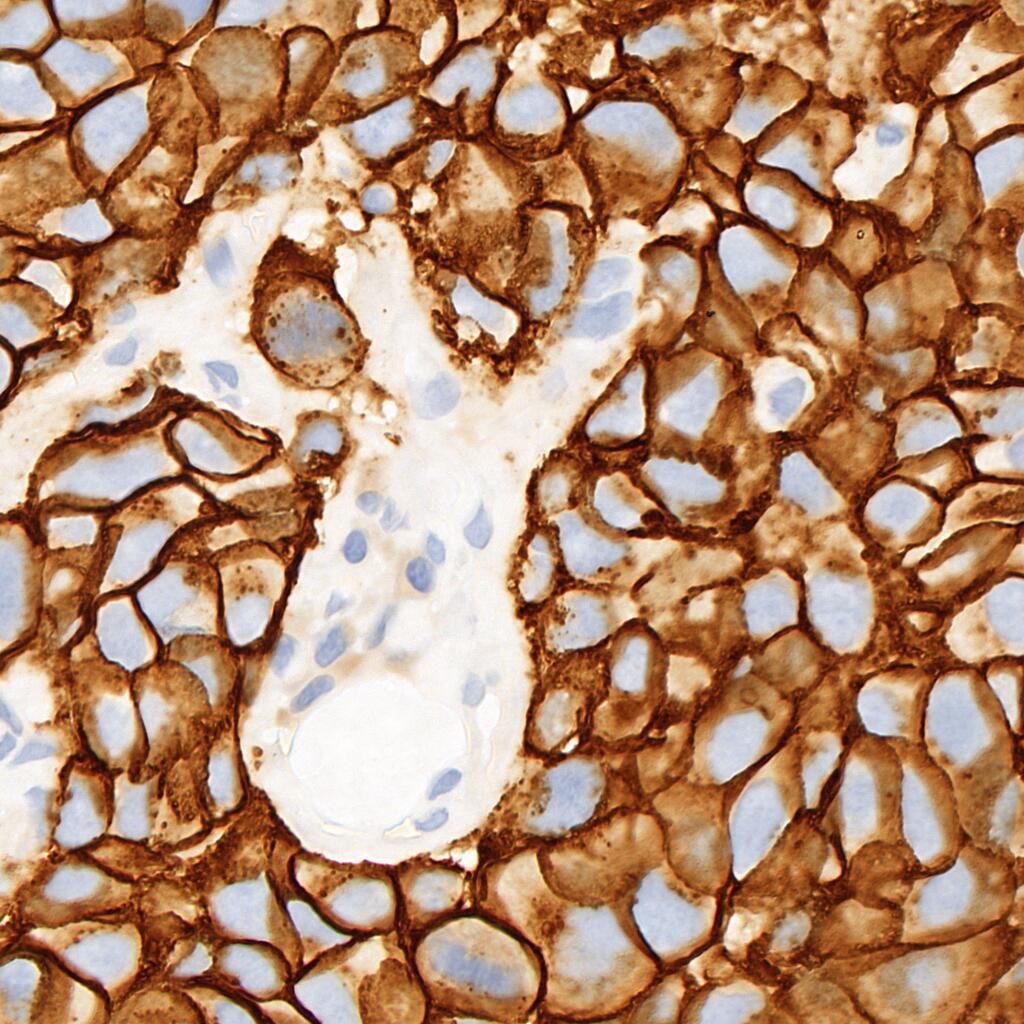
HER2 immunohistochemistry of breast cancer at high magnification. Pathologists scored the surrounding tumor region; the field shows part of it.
The region scores 3+, which is positive.